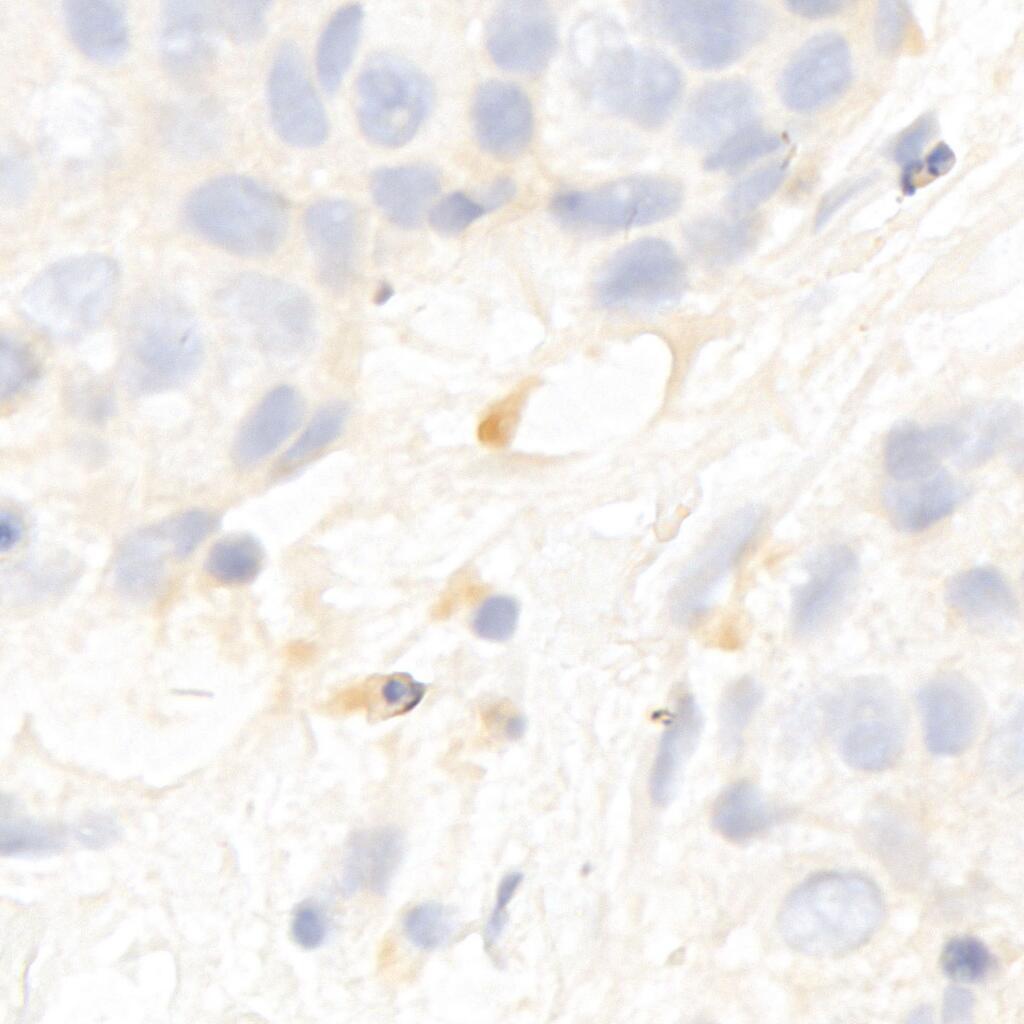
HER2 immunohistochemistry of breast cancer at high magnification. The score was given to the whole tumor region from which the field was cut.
HER2 score of the region: 0
Interpretation: negative